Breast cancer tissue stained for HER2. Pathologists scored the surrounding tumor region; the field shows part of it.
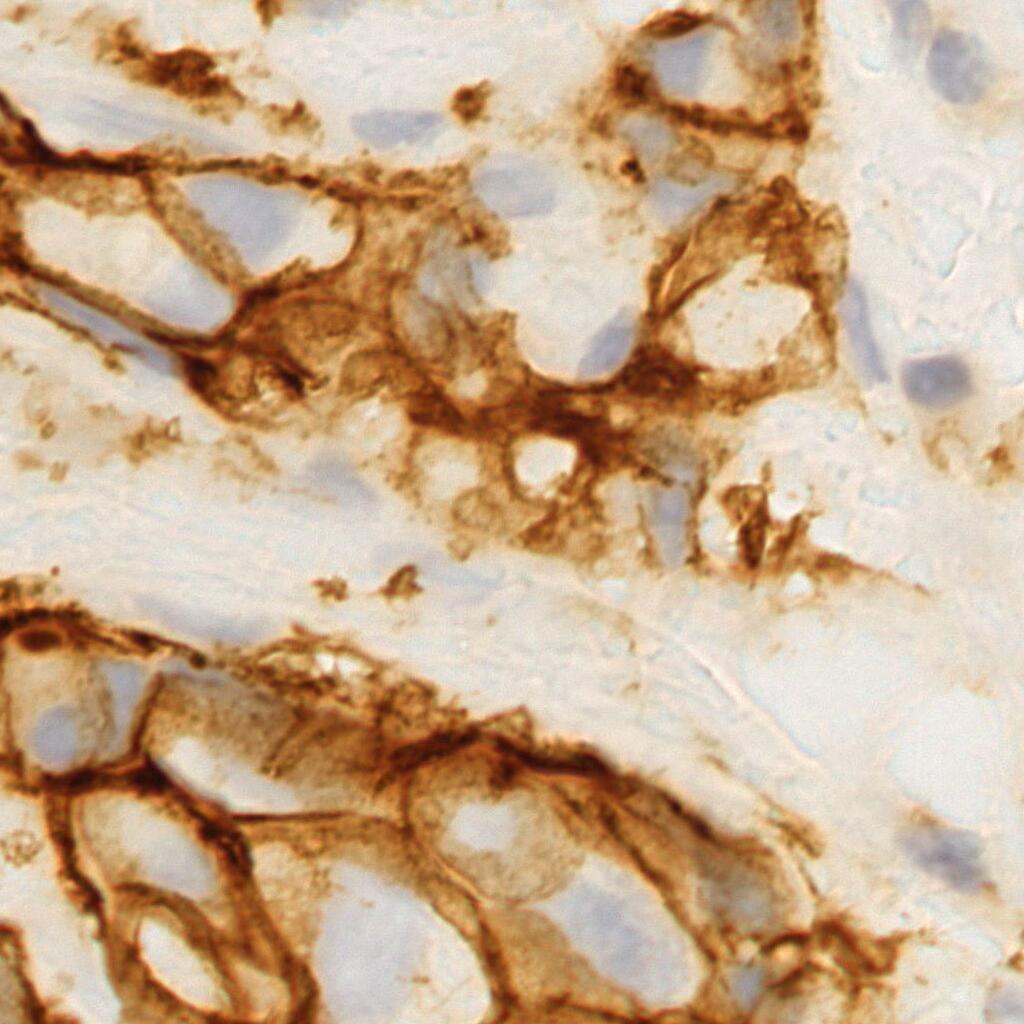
The region is positive for HER2 by immunohistochemistry (score 3+).